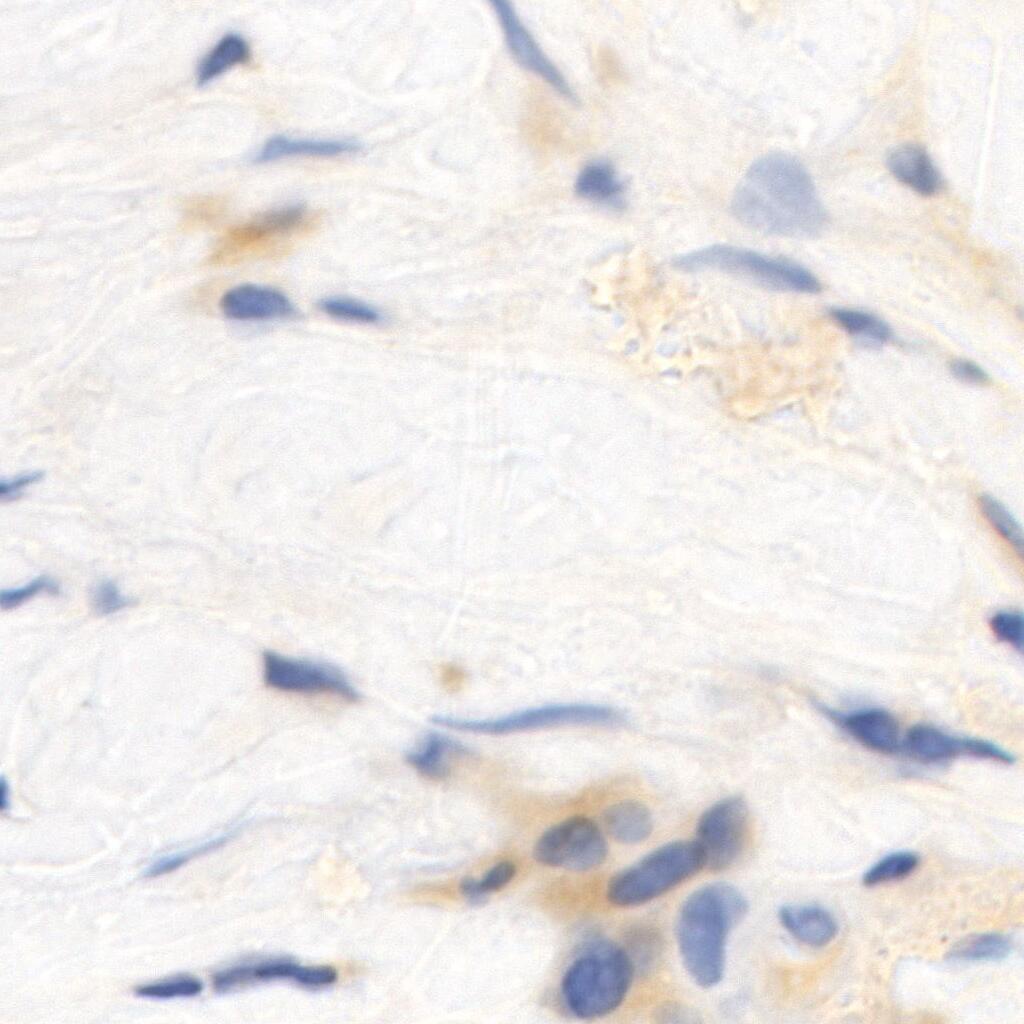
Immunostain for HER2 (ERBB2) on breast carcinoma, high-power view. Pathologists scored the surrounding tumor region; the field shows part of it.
Region's HER2 IHC score: 0, negative.